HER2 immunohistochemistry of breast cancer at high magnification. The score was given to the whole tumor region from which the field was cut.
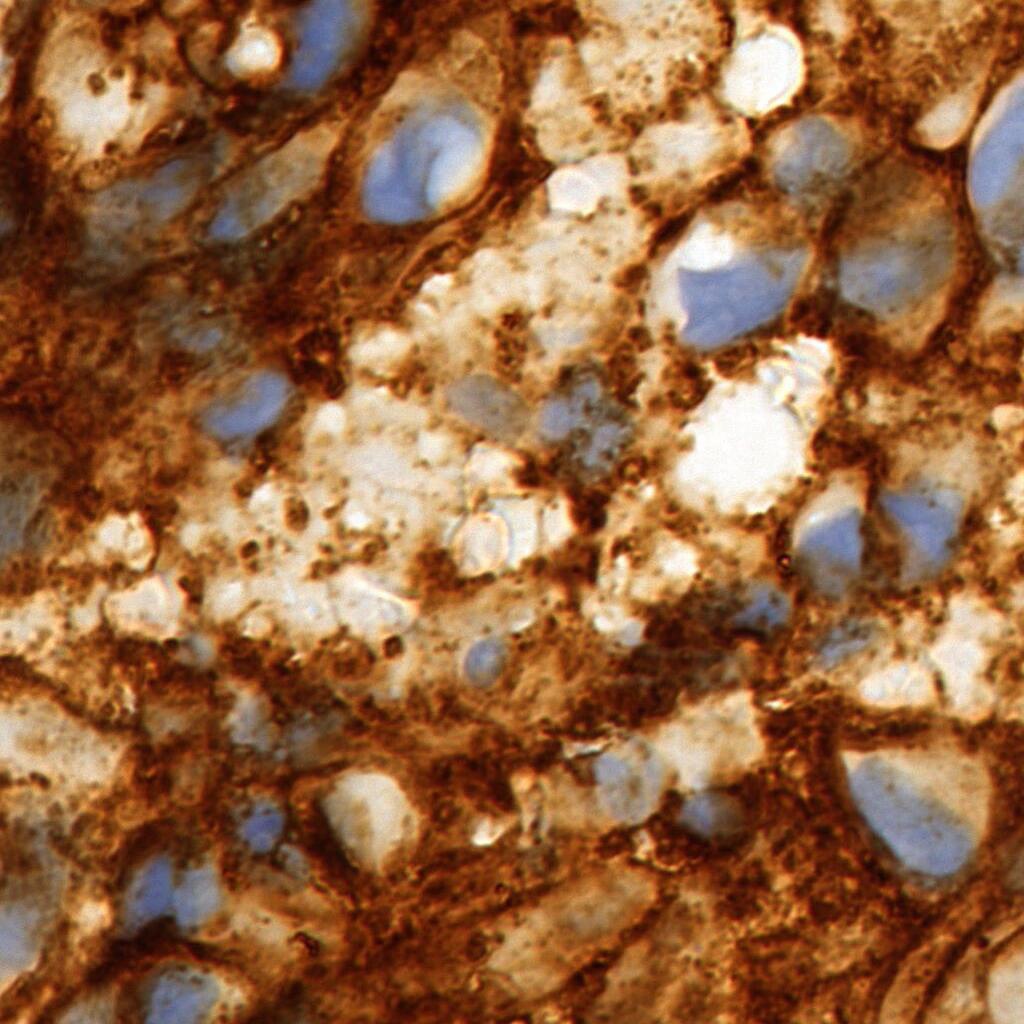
{"region_her2_score": "3+", "interpretation": "positive"}